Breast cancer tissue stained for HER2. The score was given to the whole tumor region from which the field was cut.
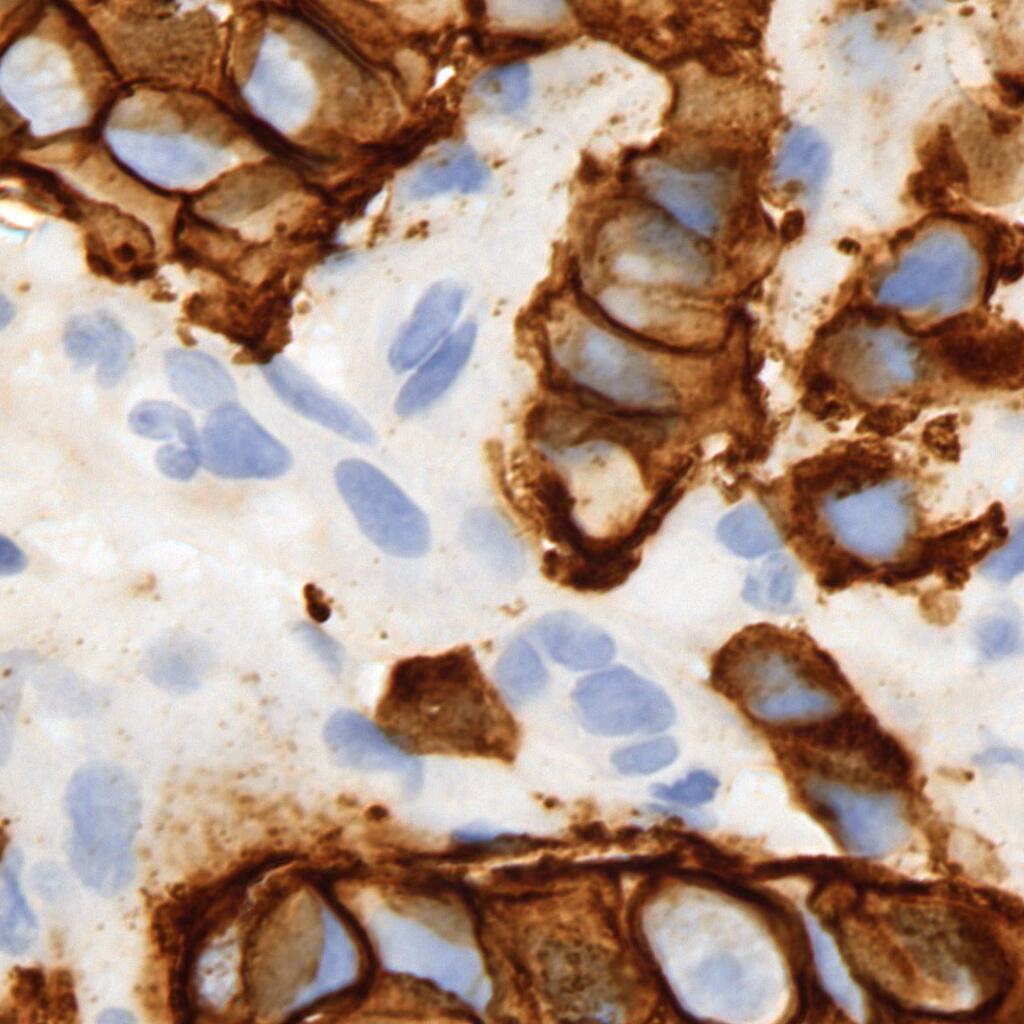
HER2 score of the region: 3+
Interpretation: positive